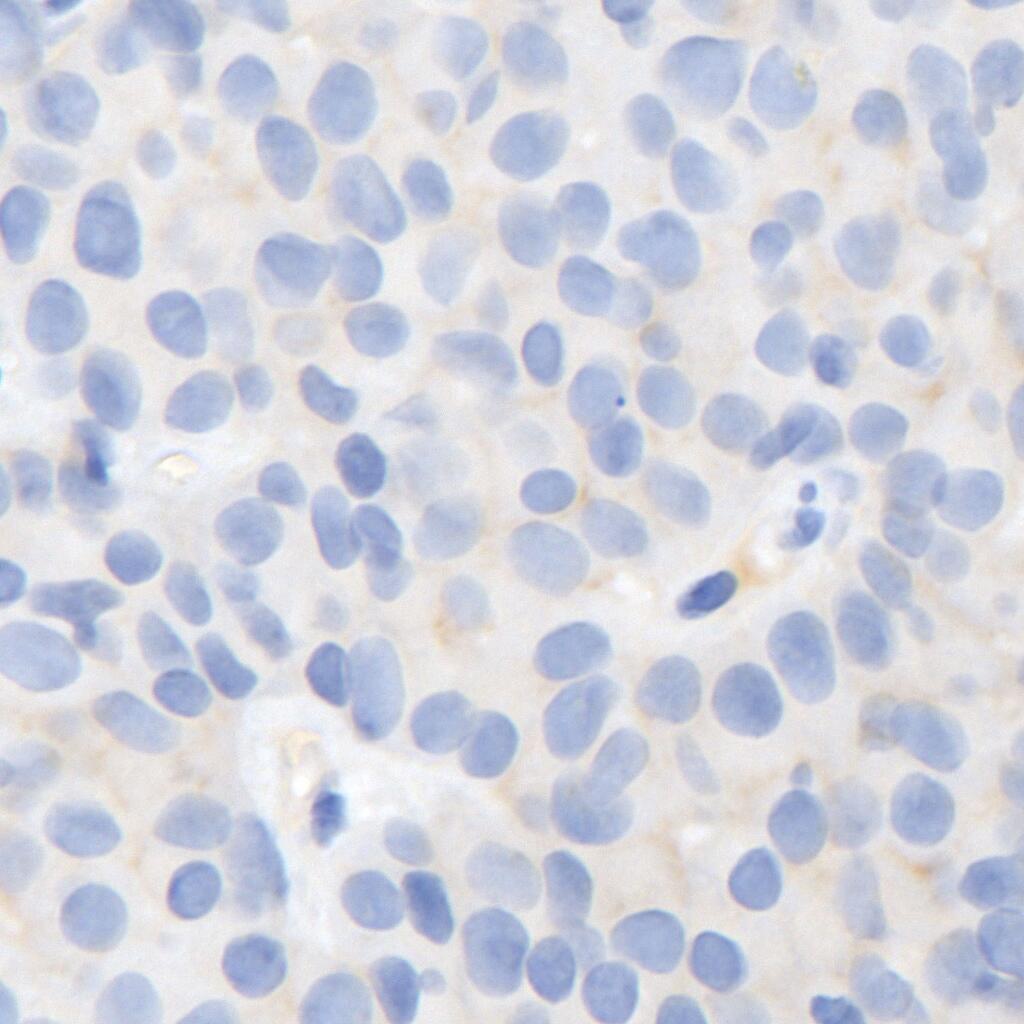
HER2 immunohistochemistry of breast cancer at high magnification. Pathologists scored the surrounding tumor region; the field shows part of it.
HER2 score of the region: 0, negative. One field does not decide a patient's score, which is read over all tumor cells in the specimen.